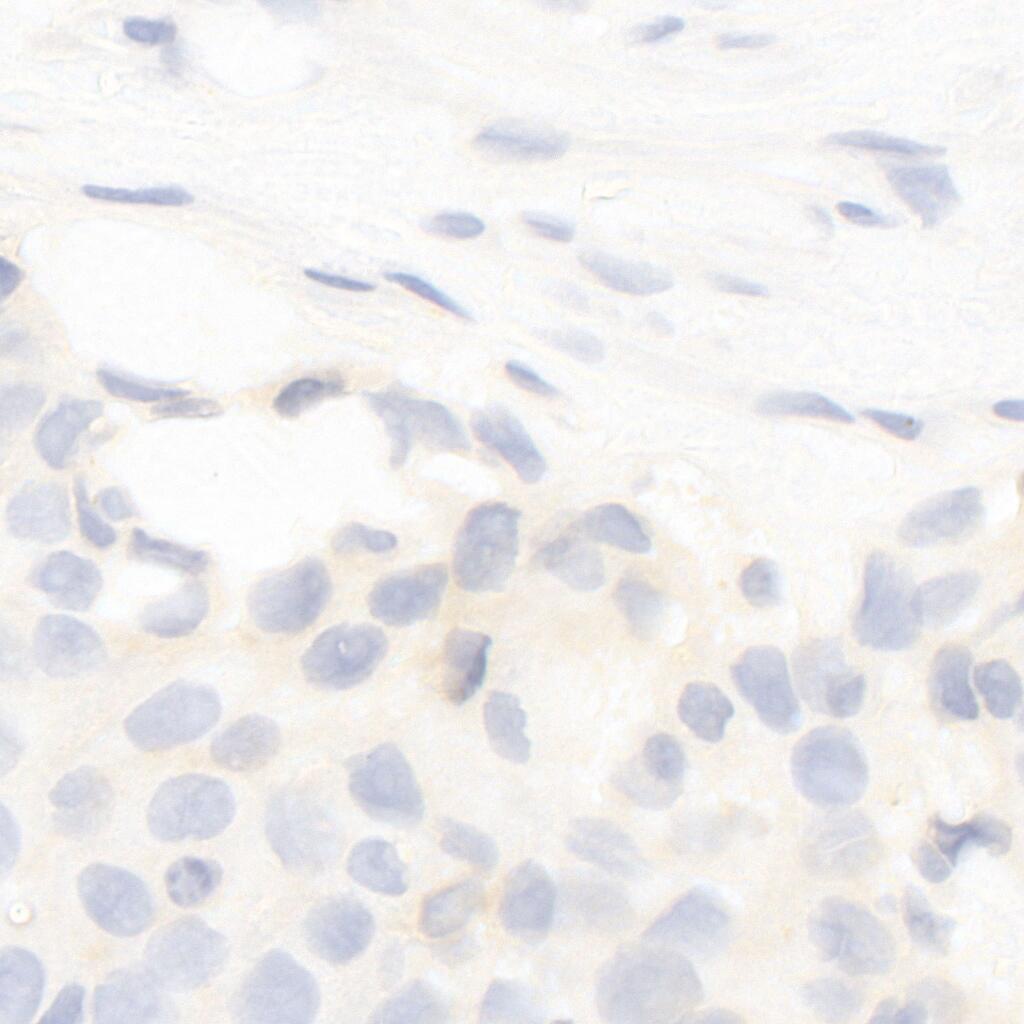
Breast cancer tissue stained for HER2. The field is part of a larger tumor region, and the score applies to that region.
IHC score of the tumor region: 0
Interpretation: negative